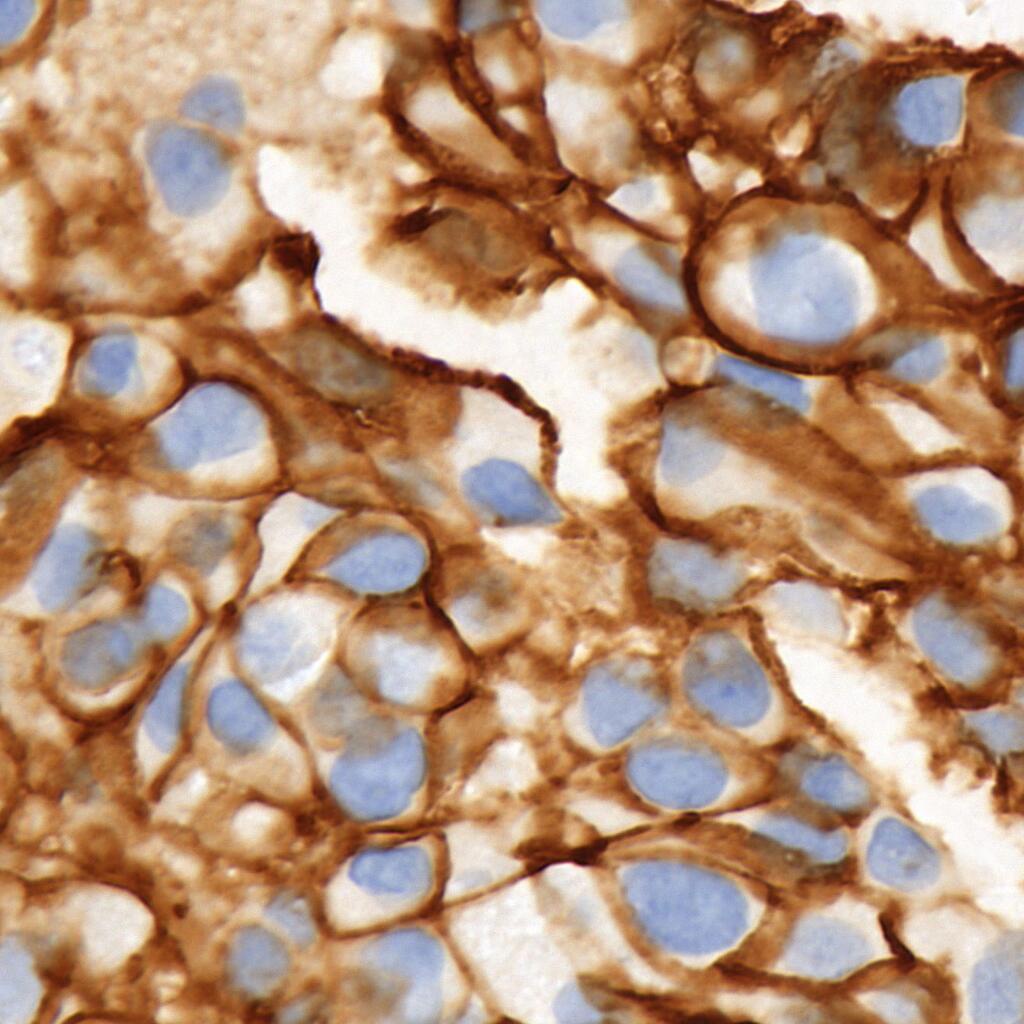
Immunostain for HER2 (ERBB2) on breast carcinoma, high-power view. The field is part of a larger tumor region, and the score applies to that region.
The region scores 3+, a score defined as strong, complete circumferential membrane staining in more than 10% of tumor cells. The result is positive.